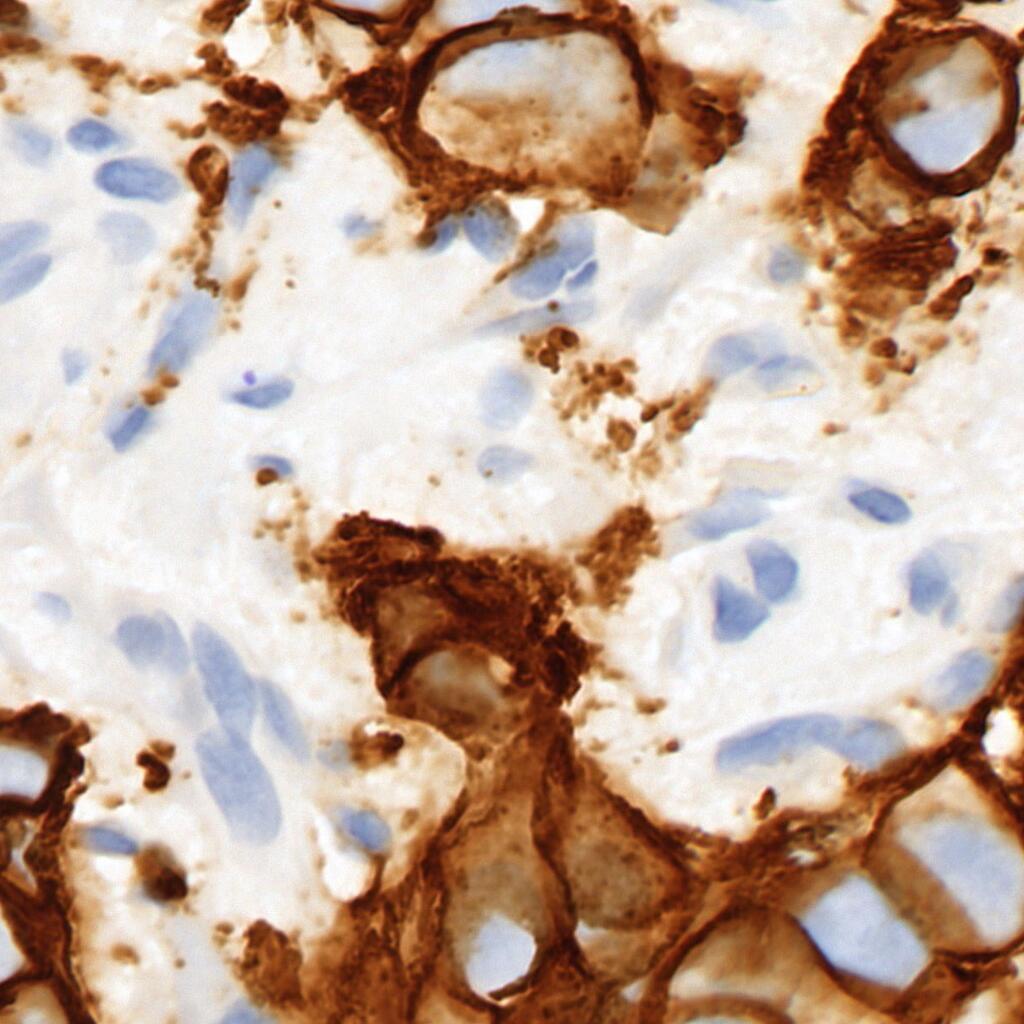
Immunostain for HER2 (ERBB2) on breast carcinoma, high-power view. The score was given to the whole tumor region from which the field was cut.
Region's HER2 IHC score: 3+, positive.